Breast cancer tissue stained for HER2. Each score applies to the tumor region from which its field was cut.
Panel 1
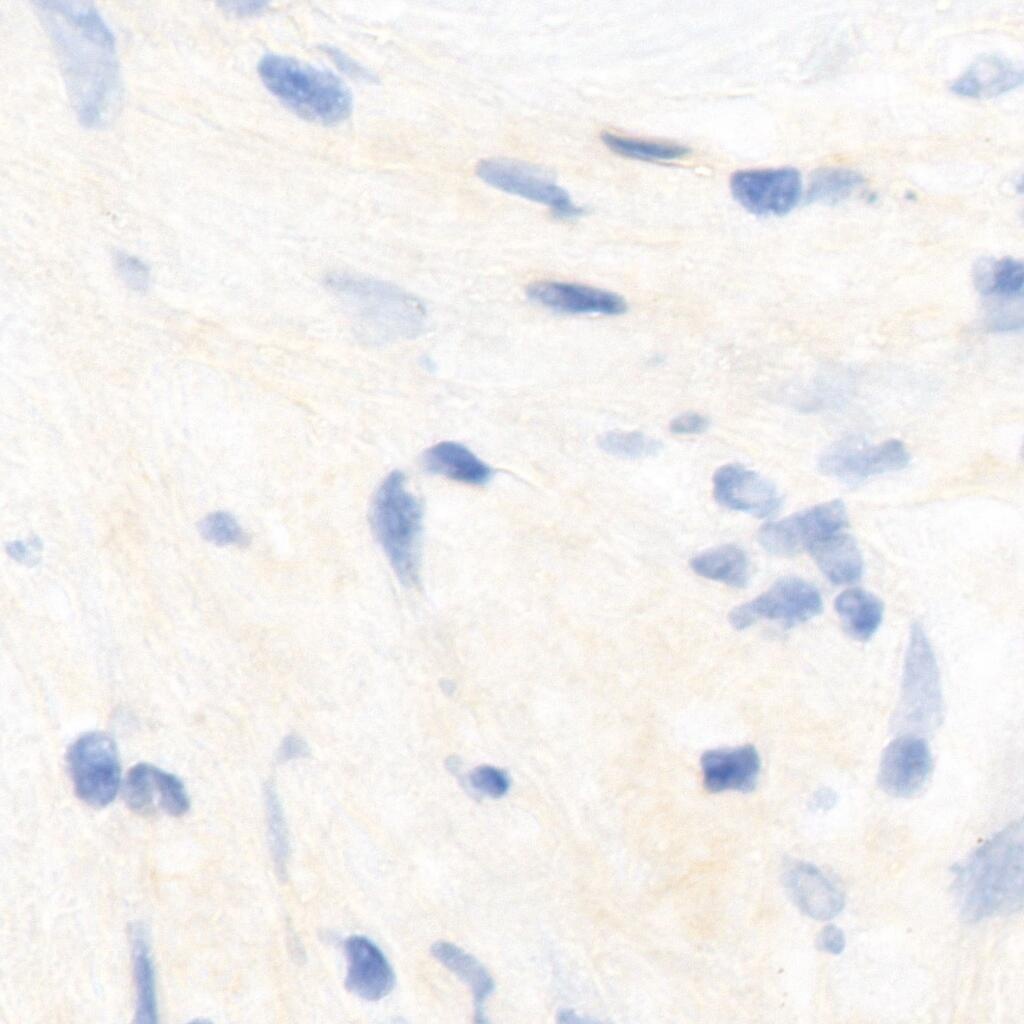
HER2 score of the region: 0
Interpretation: negative
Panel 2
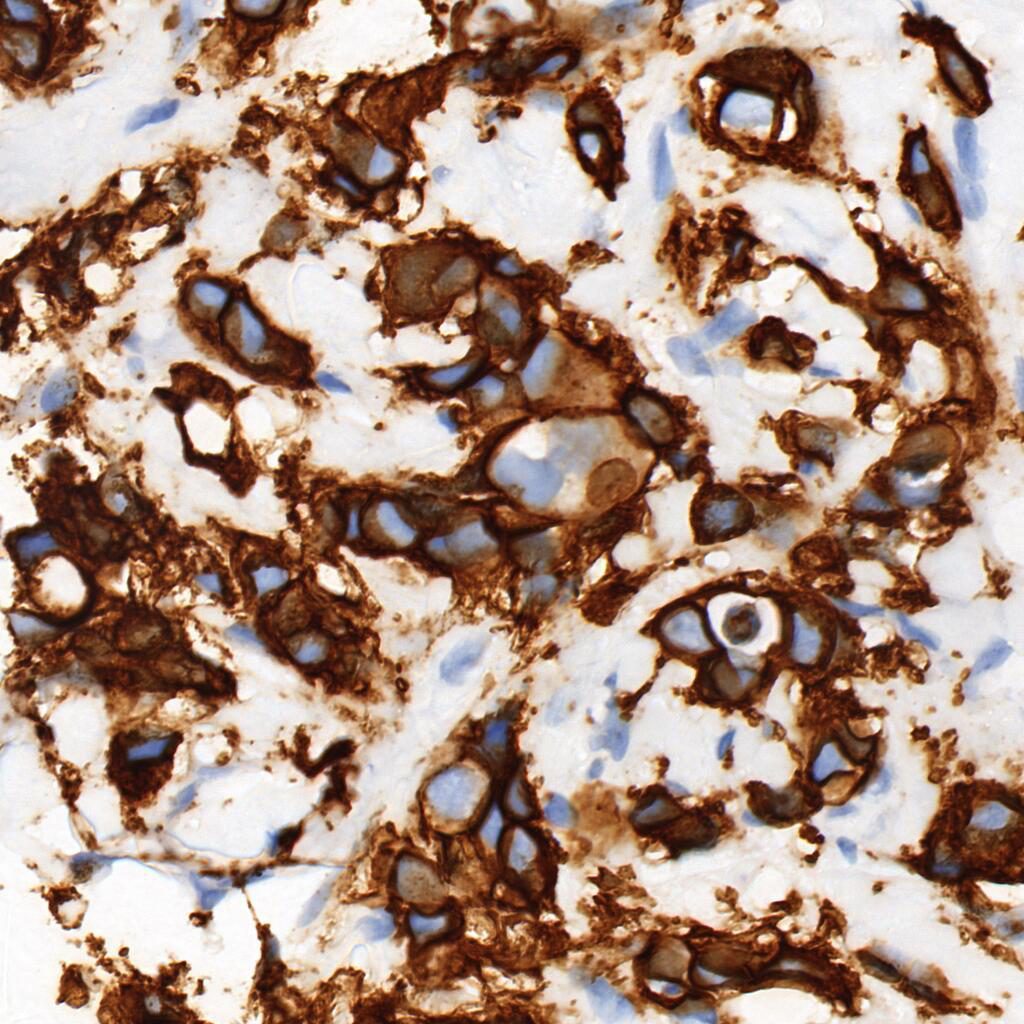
Region's HER2 IHC score: 3+
Interpretation: positive
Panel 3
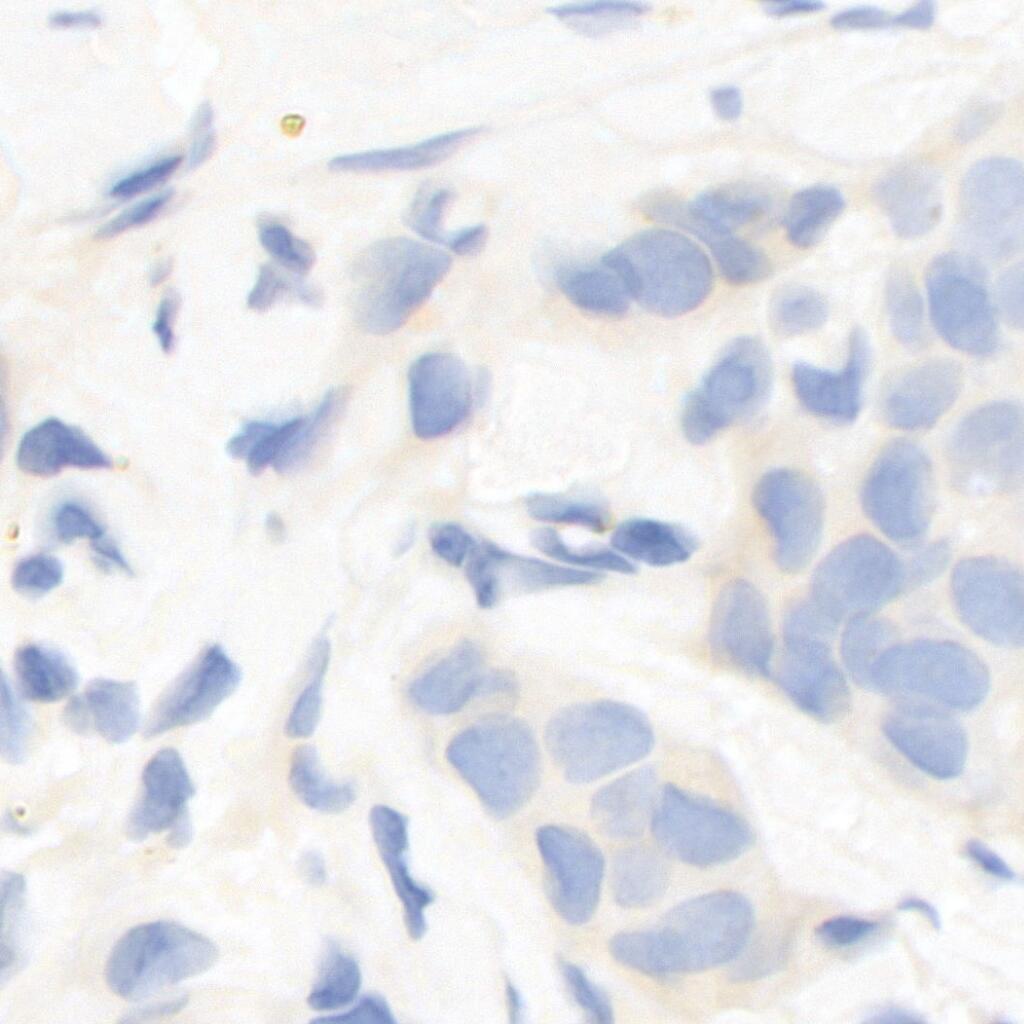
IHC score of the tumor region: 0
Interpretation: negative